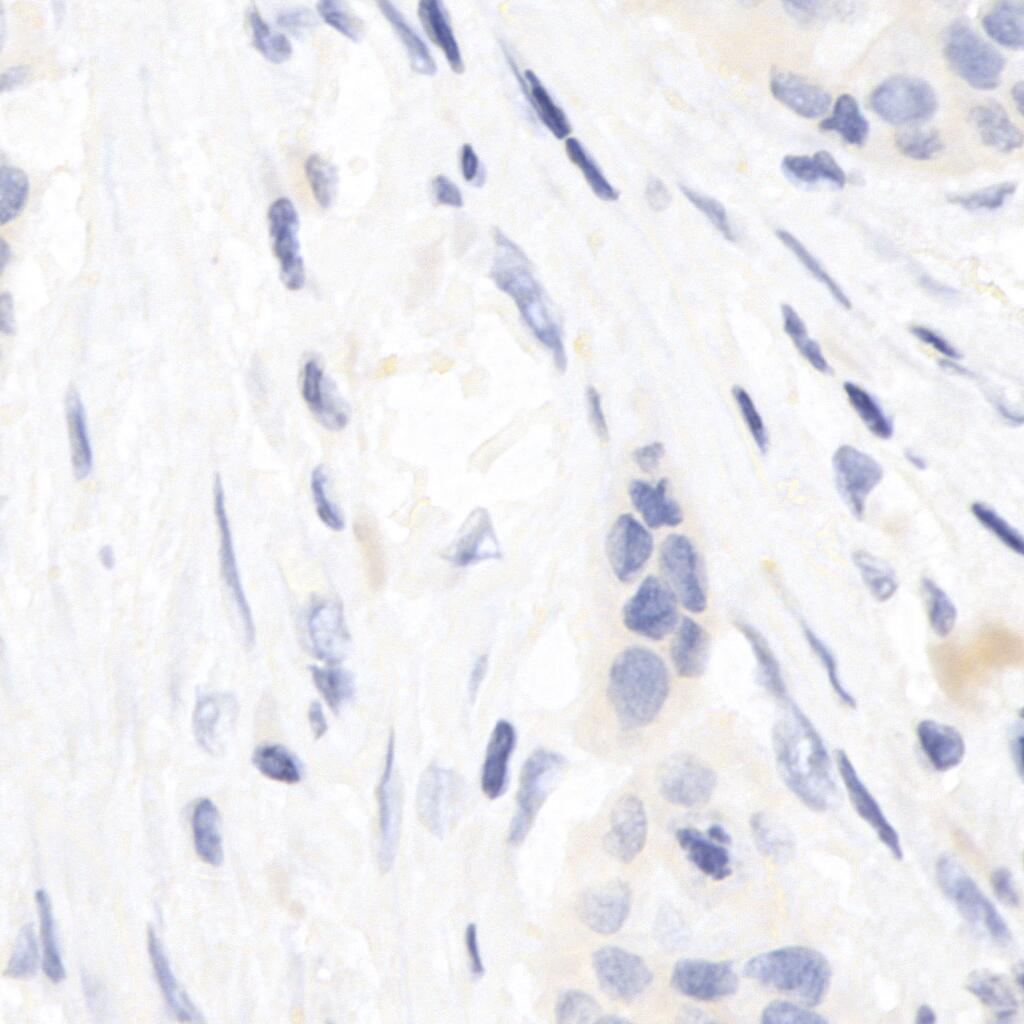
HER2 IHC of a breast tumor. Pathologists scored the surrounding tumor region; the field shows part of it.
The region is negative for HER2 by immunohistochemistry (score 0). One field does not decide a patient's score, which is read over all tumor cells in the specimen.